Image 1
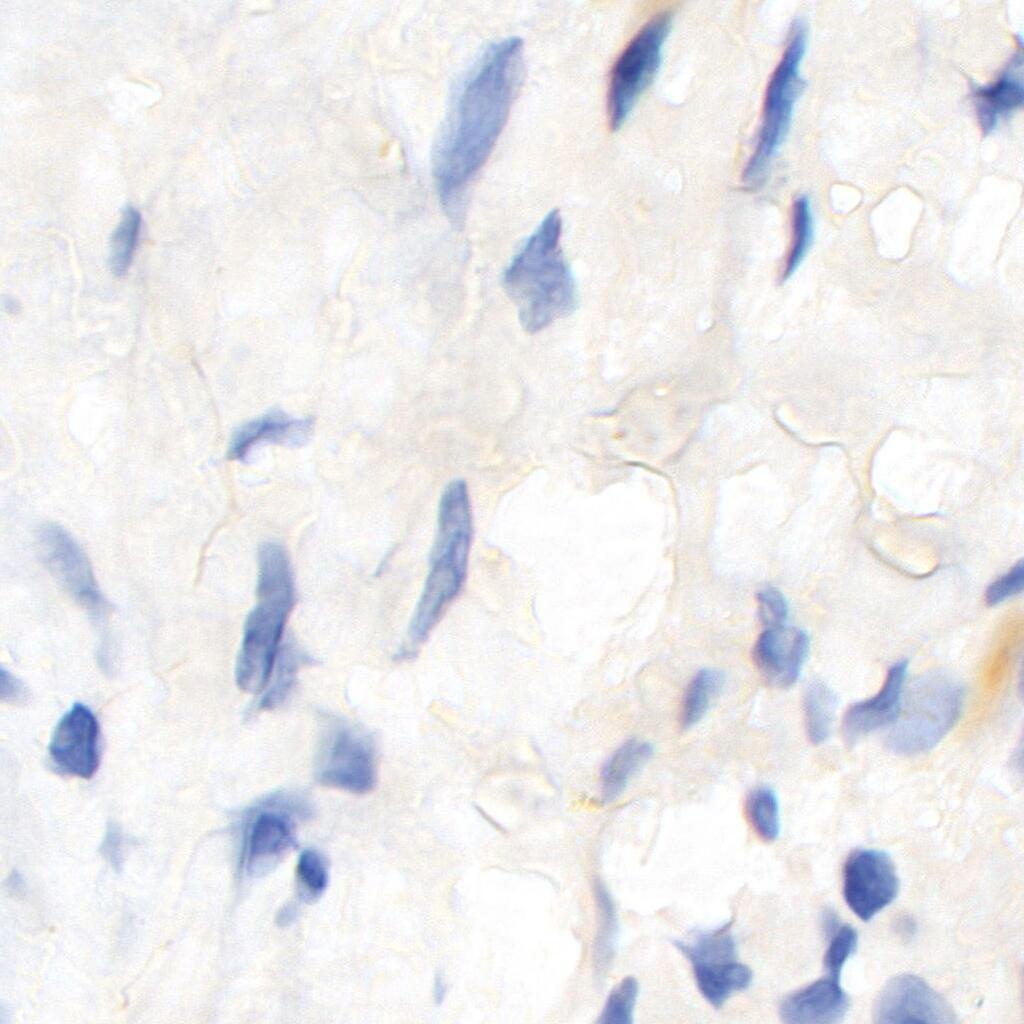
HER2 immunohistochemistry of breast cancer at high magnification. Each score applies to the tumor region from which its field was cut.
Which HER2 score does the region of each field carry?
The region scores 0, which is negative.
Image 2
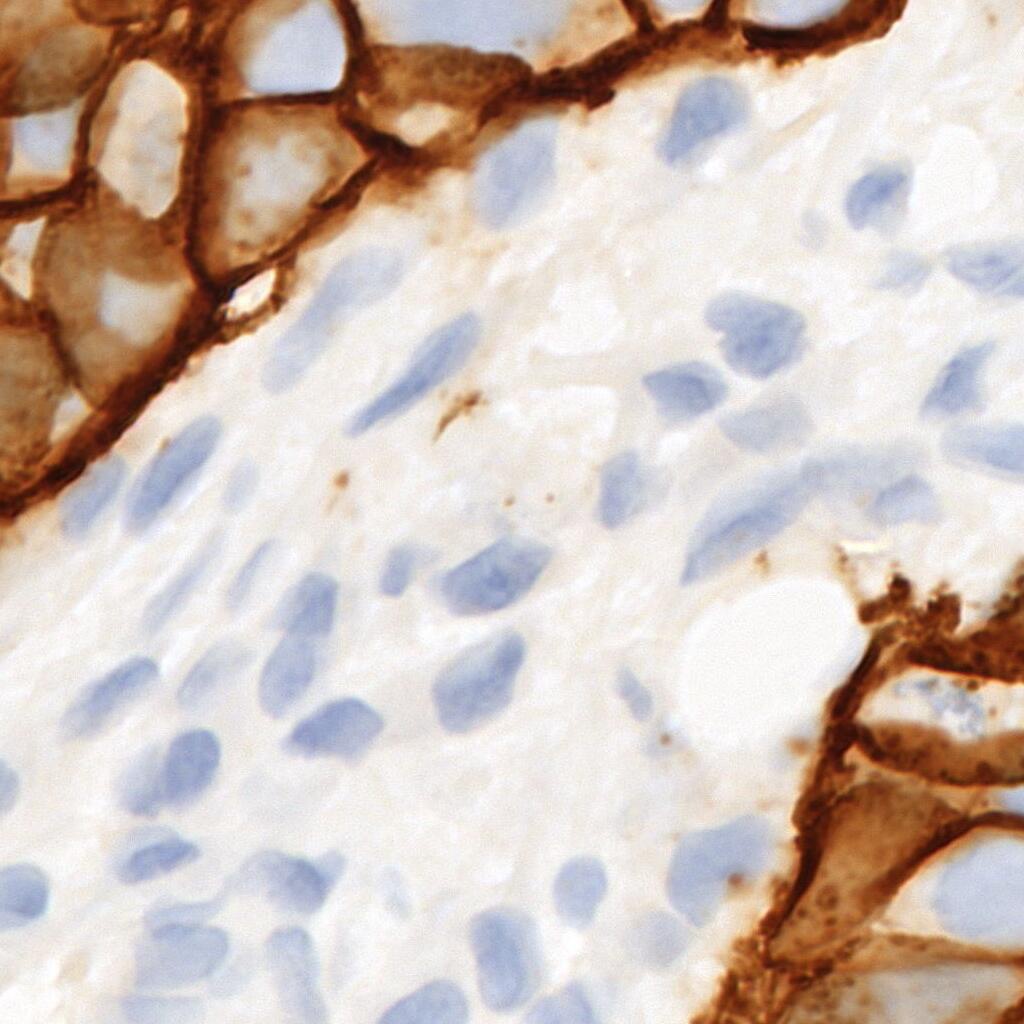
IHC score of the tumor region: 3+, positive. This score means strong, complete circumferential membrane staining in more than 10% of tumor cells.